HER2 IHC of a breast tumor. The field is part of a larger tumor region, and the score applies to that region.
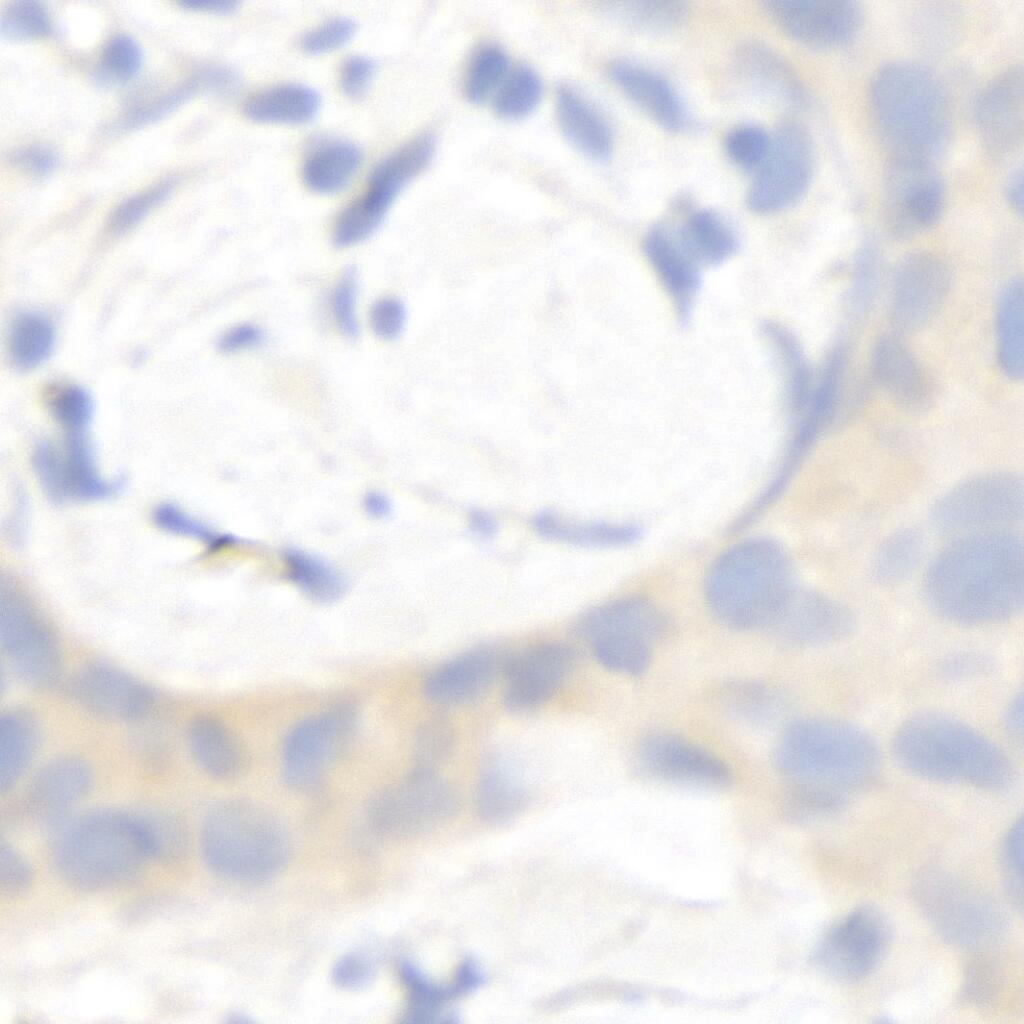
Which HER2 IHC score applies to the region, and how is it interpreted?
IHC score of the tumor region: 0 (negative). One field does not decide a patient's score, which is read over all tumor cells in the specimen.